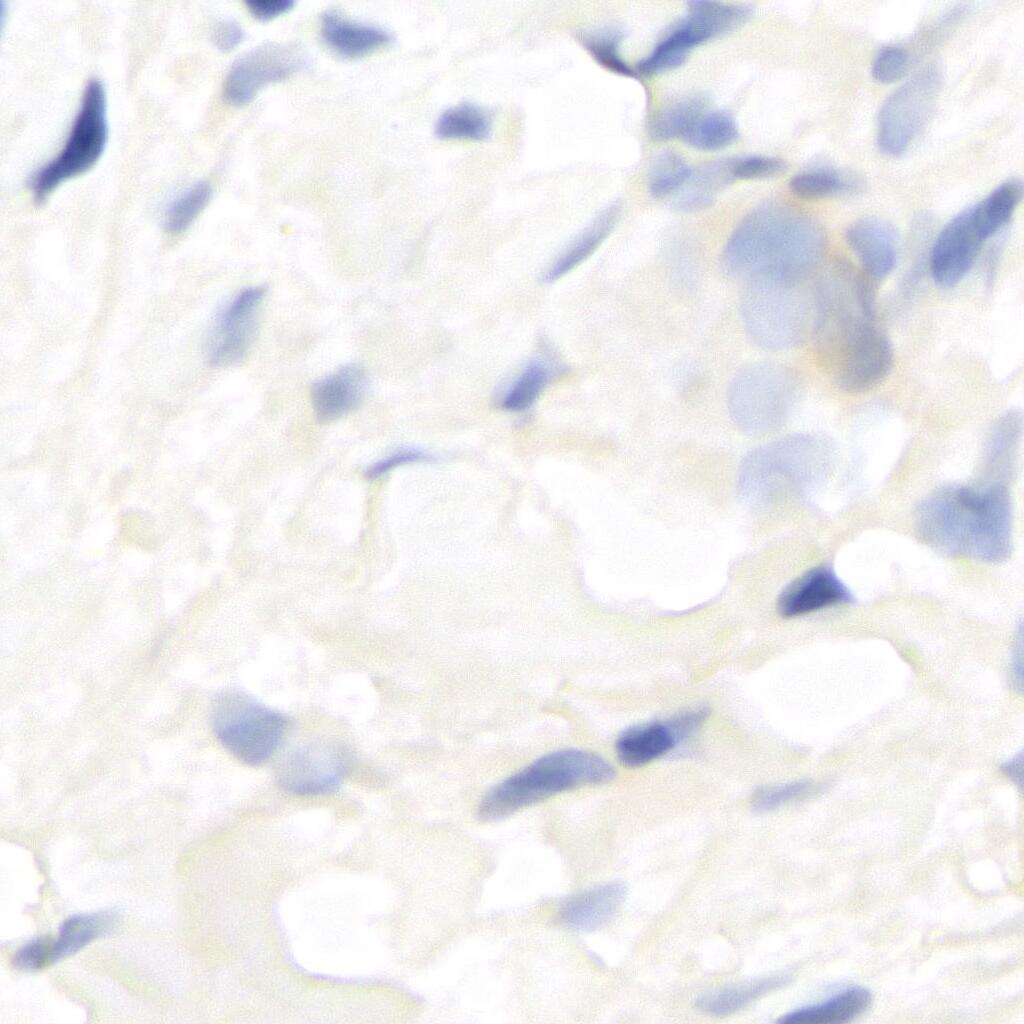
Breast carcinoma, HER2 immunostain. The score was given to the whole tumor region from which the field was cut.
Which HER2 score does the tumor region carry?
HER2 score of the region: 0, negative.